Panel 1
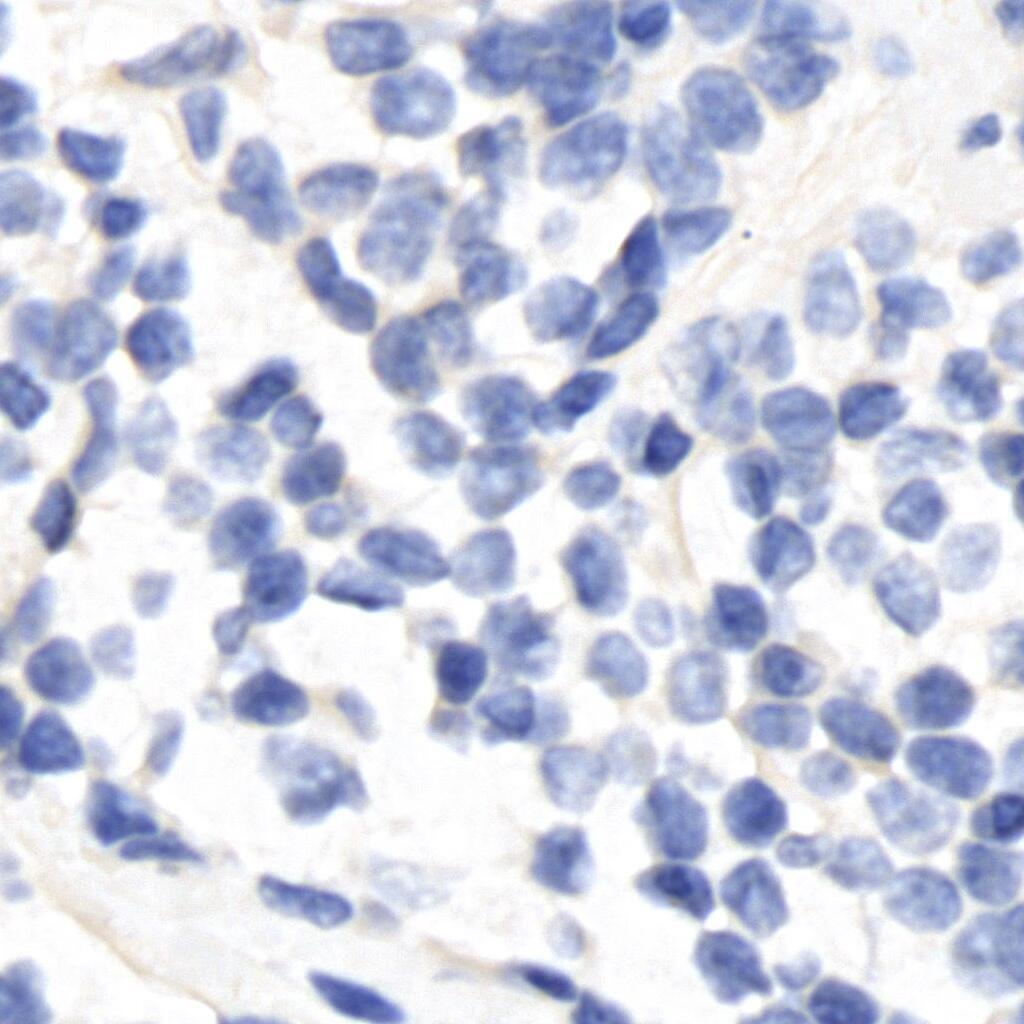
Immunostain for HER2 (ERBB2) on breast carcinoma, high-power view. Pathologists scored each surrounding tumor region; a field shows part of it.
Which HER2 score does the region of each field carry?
The region scores 0, which is negative.
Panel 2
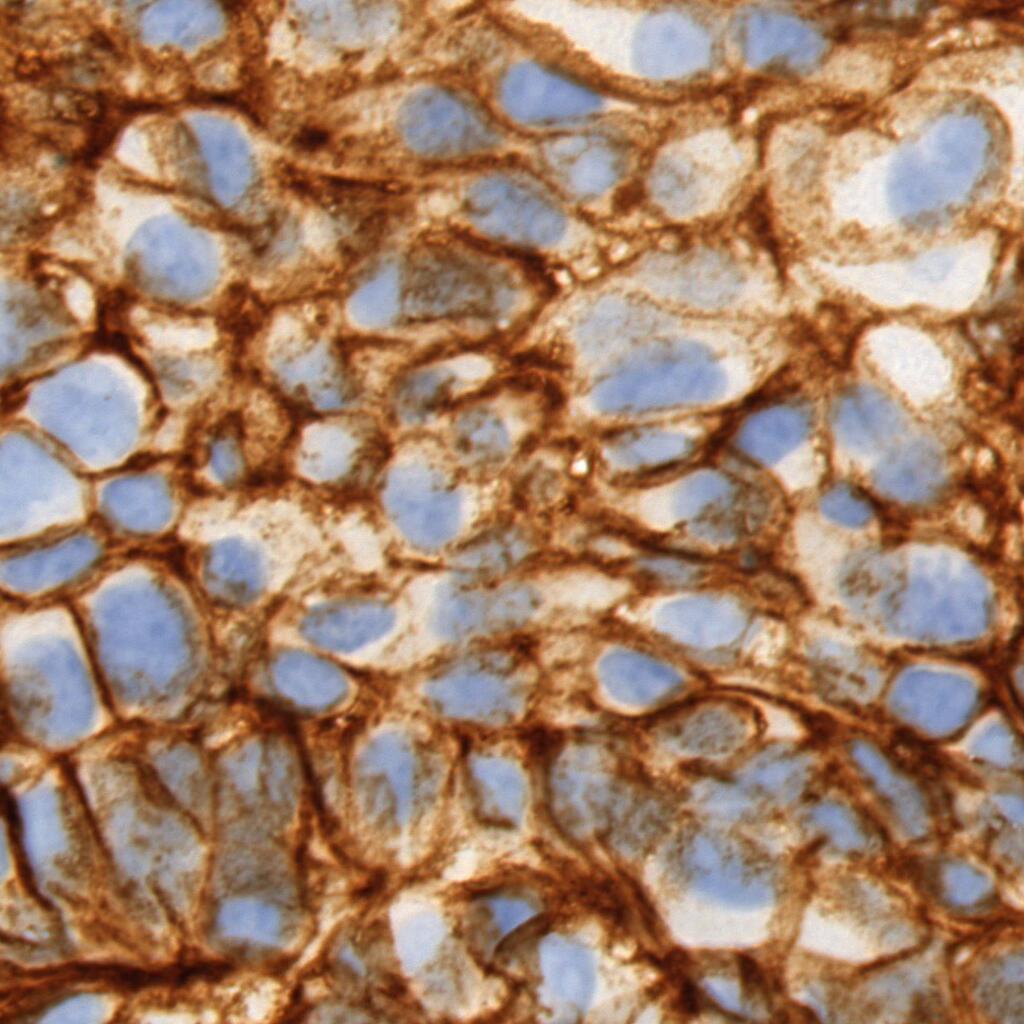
The region is positive for HER2 by immunohistochemistry (score 3+).